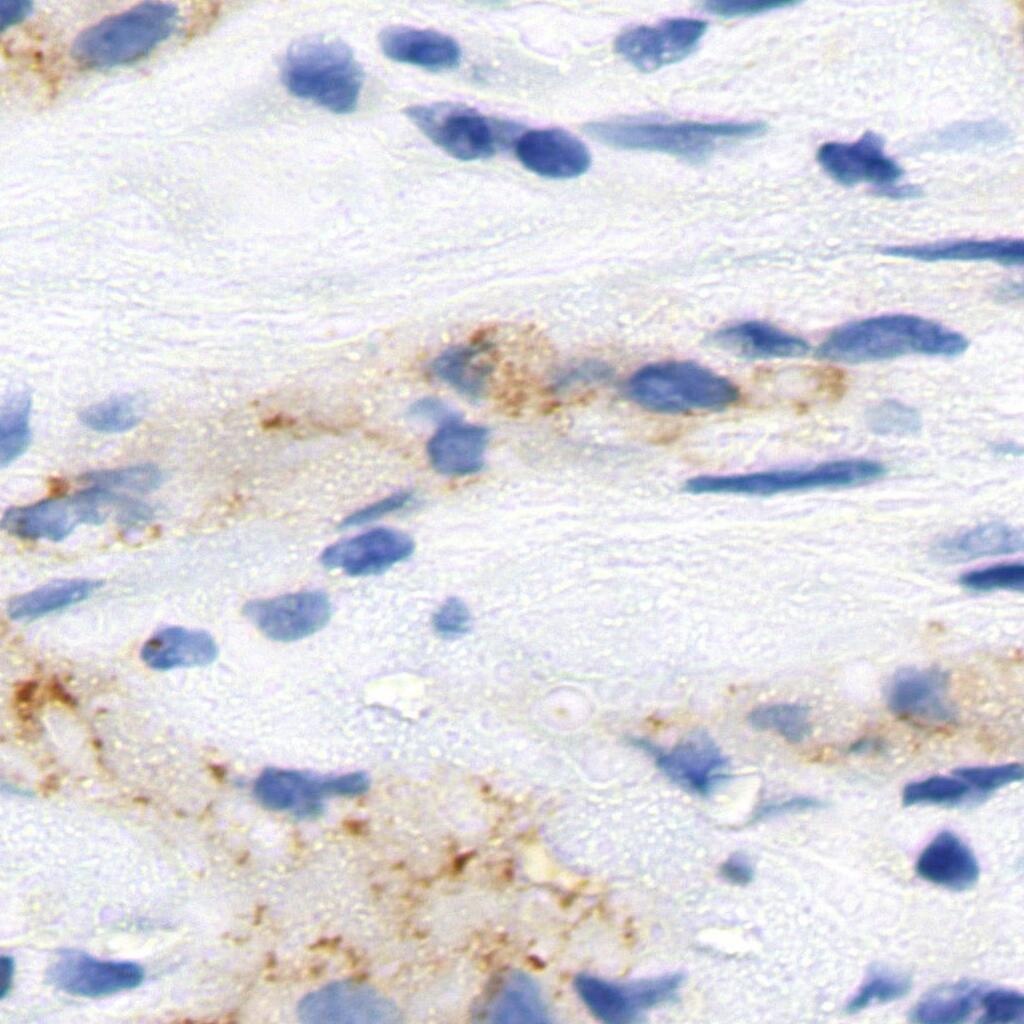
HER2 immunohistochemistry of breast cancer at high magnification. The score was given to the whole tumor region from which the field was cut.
Region's HER2 IHC score: 2+
Interpretation: equivocal. In situ hybridization is needed.